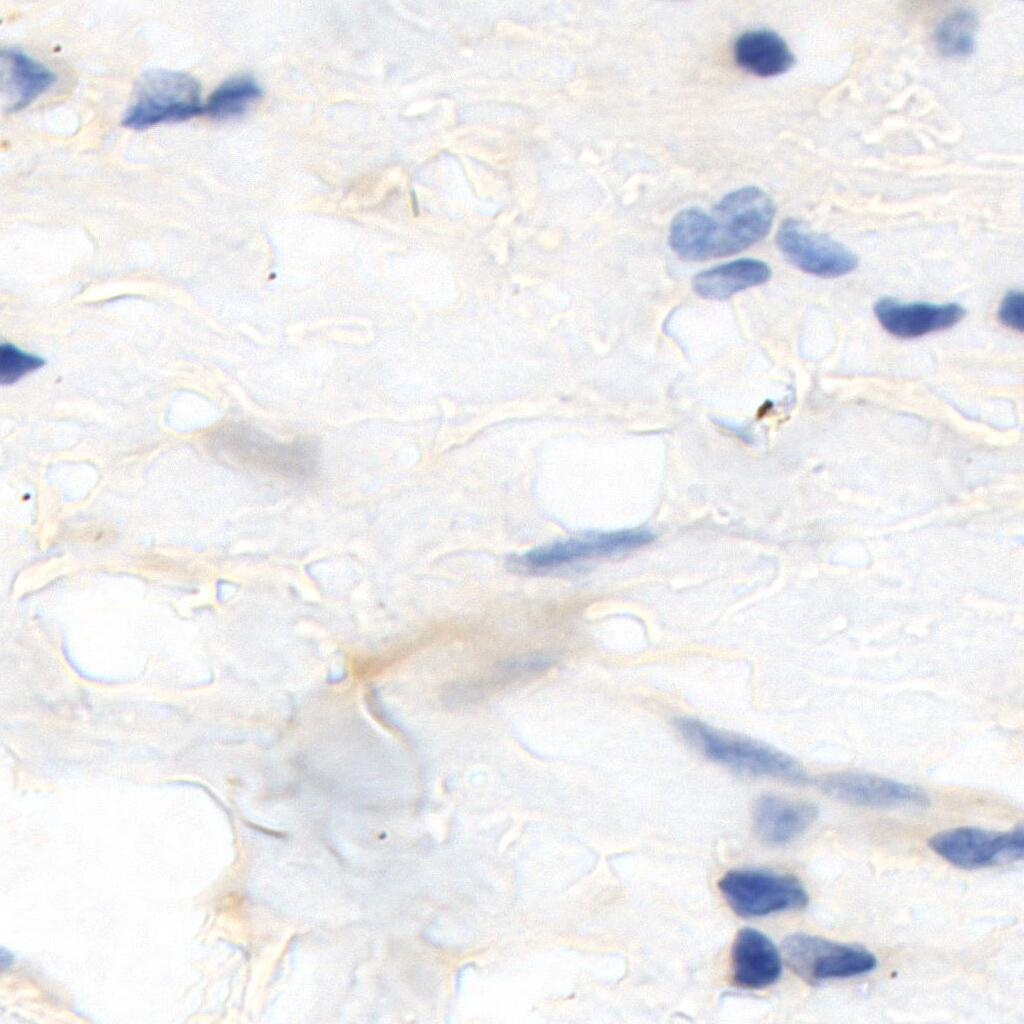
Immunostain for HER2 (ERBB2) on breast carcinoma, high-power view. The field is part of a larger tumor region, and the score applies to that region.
HER2 score of the region: 0, negative.